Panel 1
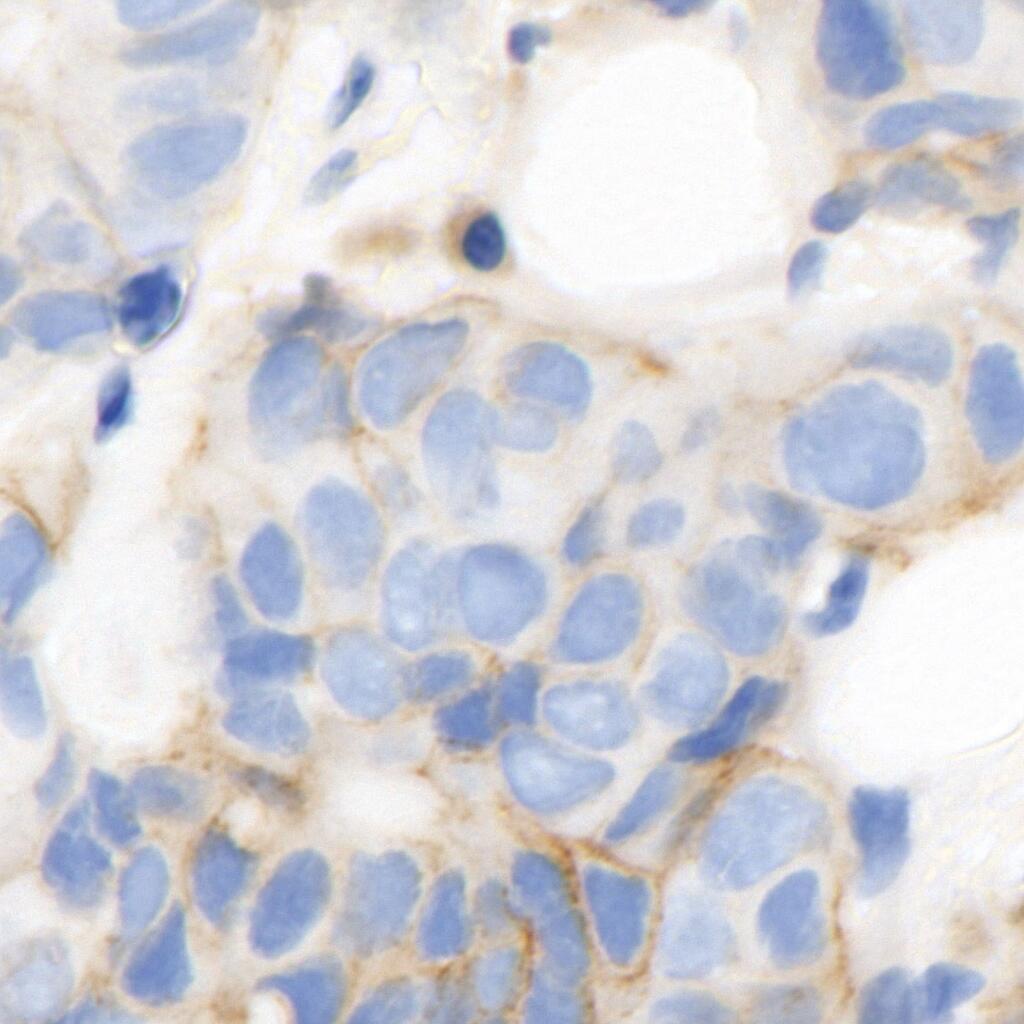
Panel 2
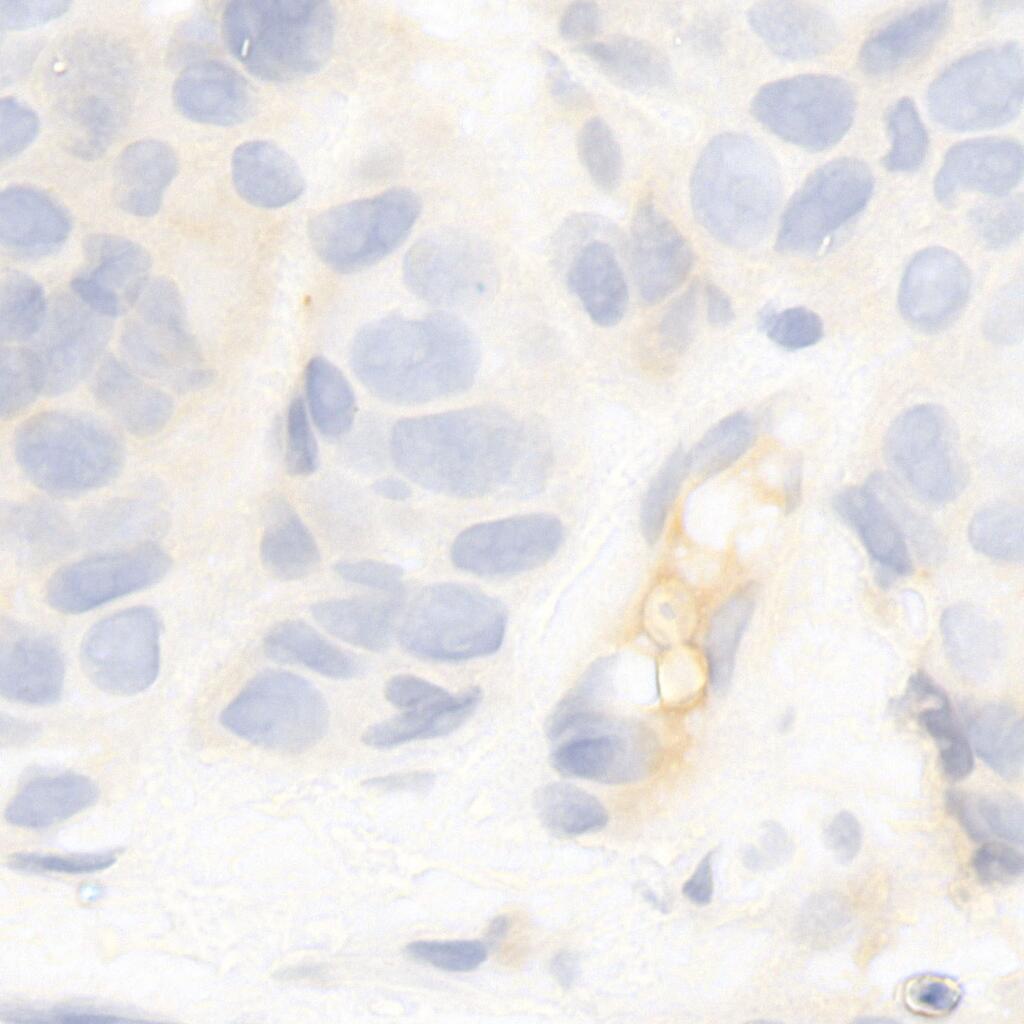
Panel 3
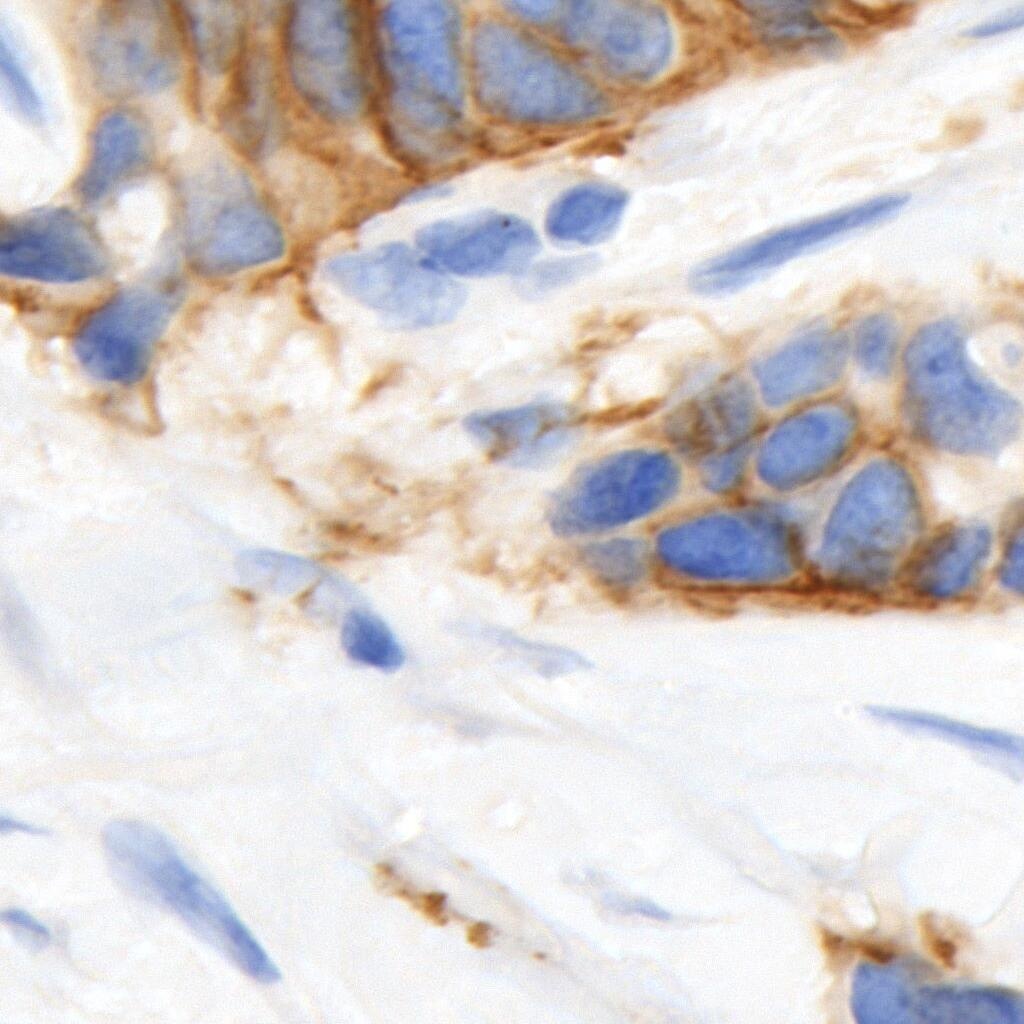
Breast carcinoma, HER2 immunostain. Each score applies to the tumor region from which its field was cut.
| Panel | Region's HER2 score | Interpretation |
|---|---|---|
| 1 | 1+ | negative |
| 2 | 0 | negative |
| 3 | 2+ | equivocal |